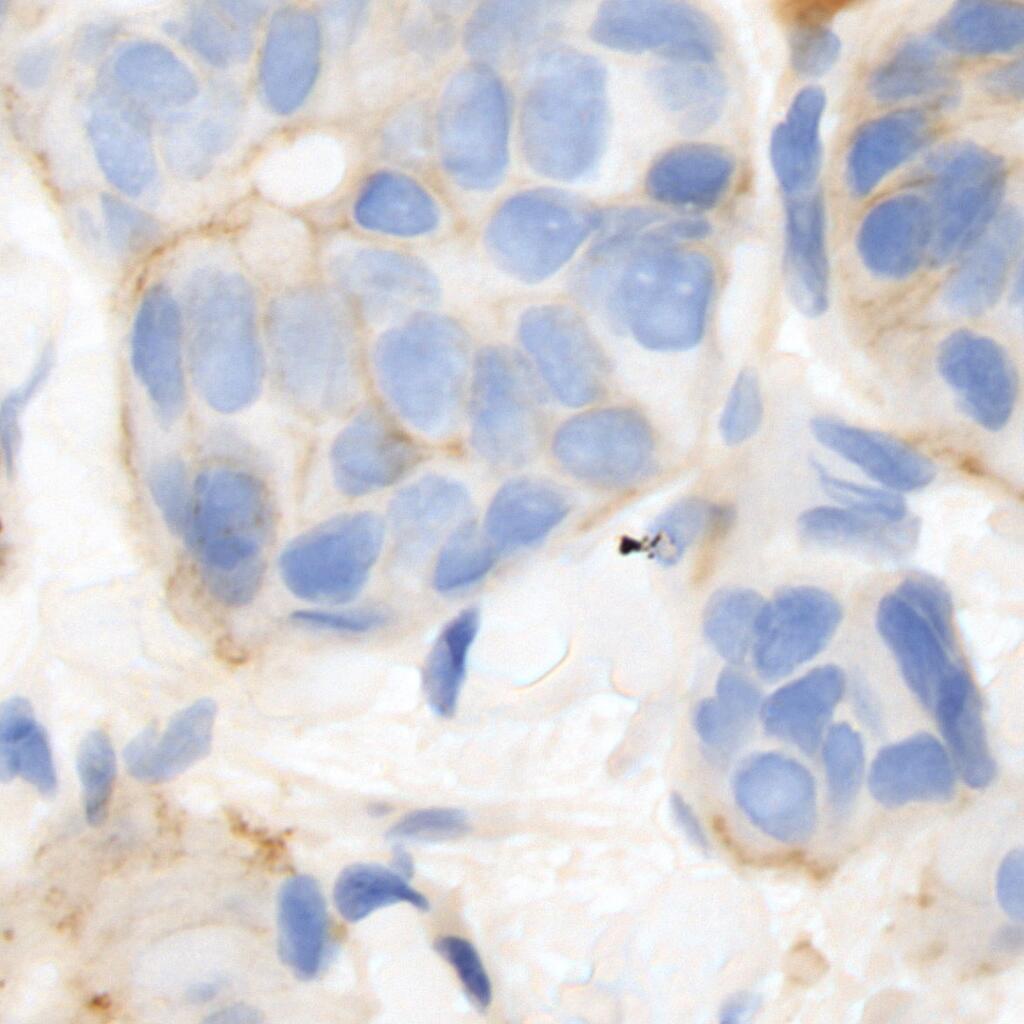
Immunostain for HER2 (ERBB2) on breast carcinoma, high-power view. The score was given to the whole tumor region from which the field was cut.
HER2 score of the region: 1+ (negative).